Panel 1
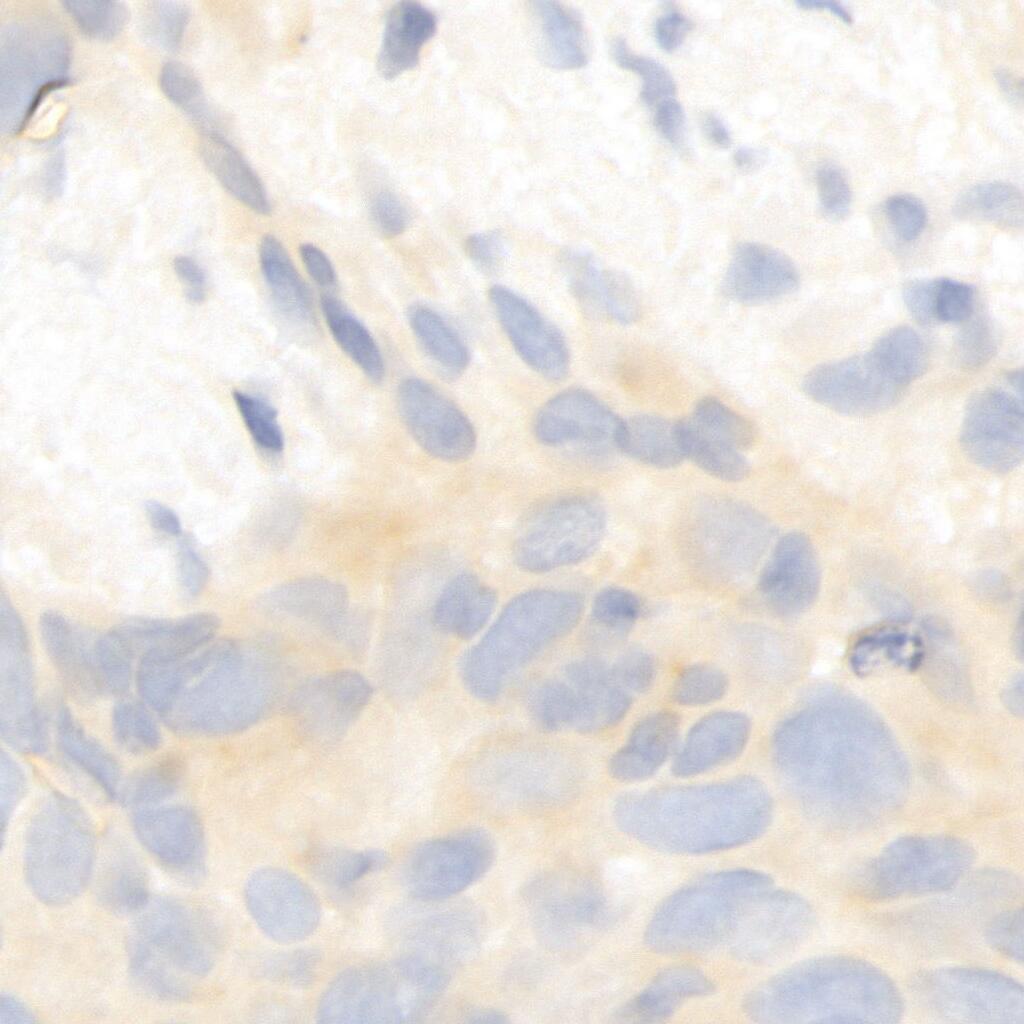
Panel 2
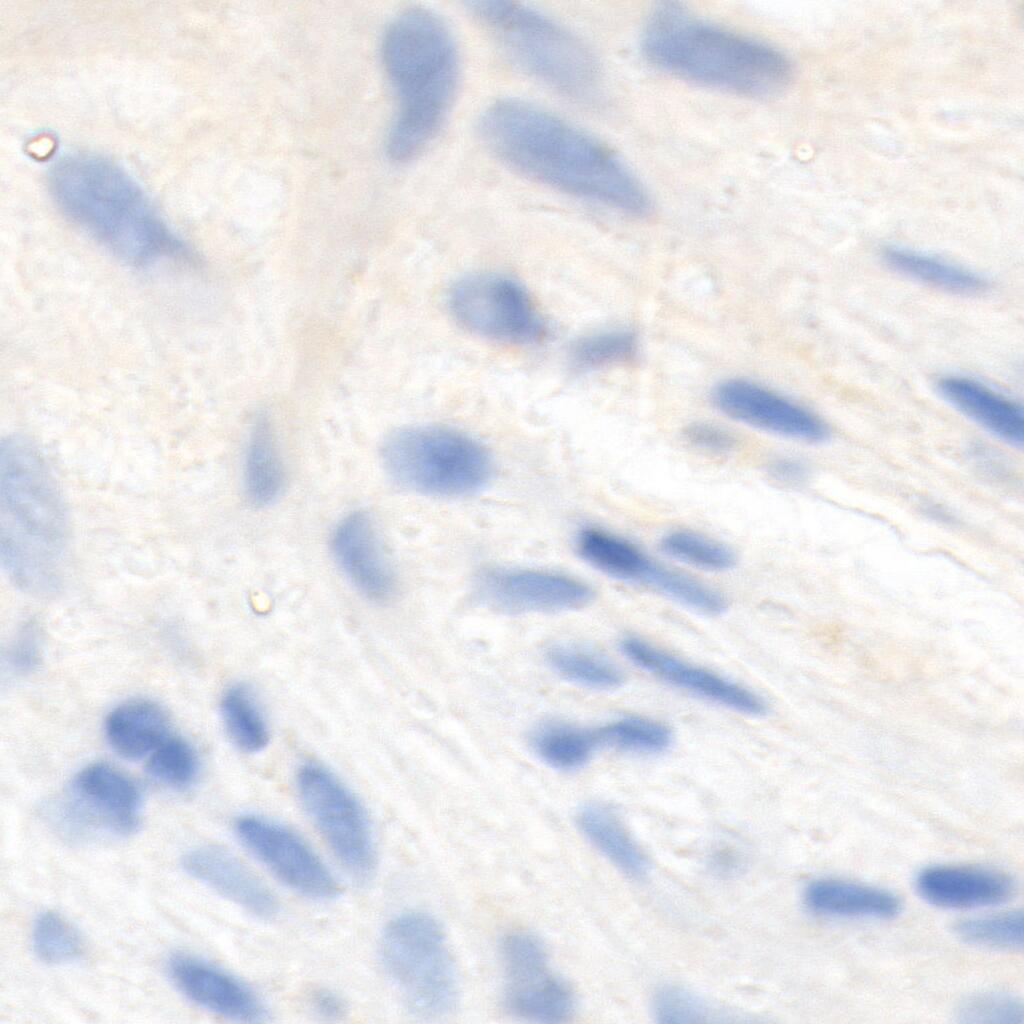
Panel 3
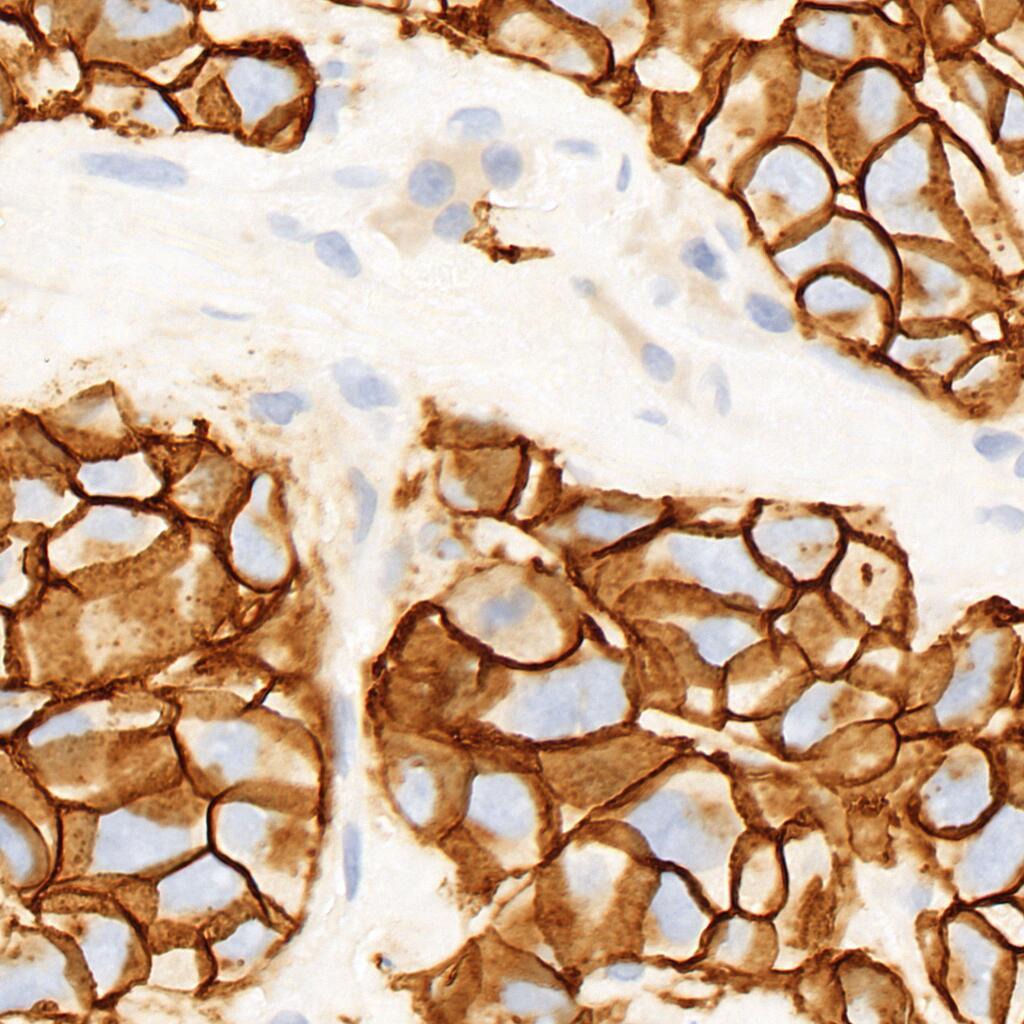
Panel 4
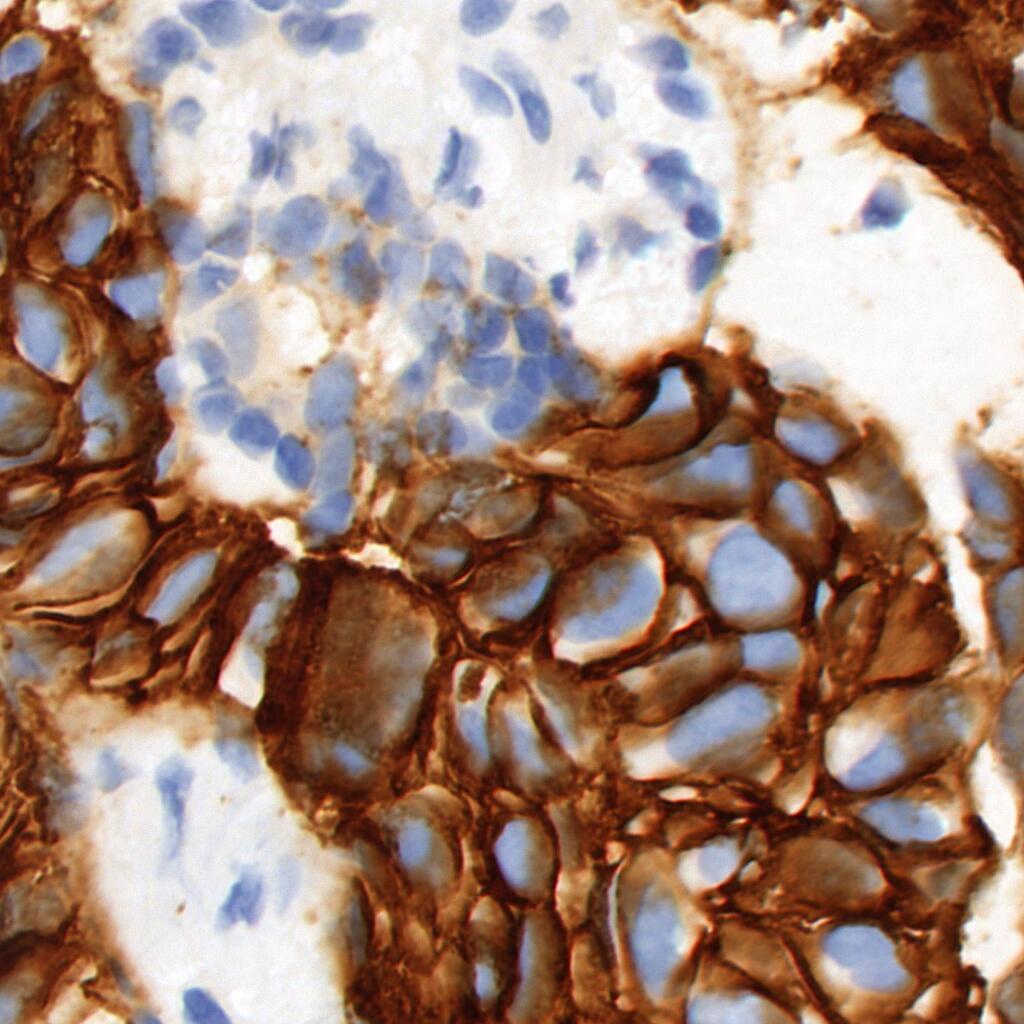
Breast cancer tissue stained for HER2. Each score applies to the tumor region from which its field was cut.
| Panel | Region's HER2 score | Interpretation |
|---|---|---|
| 1 | 1+ | negative |
| 2 | 0 | negative |
| 3 | 3+ | positive |
| 4 | 3+ | positive |